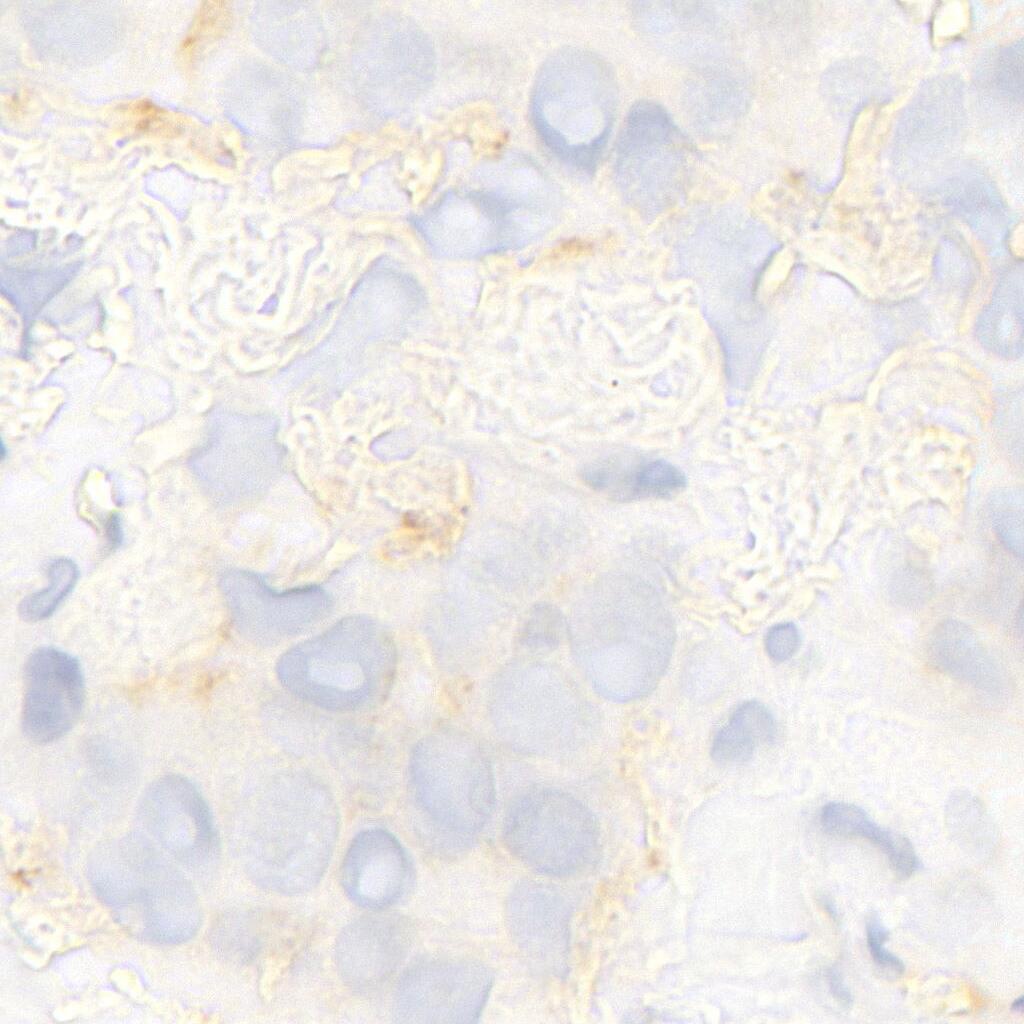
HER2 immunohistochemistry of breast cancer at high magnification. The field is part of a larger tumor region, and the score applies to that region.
Region's HER2 IHC score: 0
Interpretation: negative